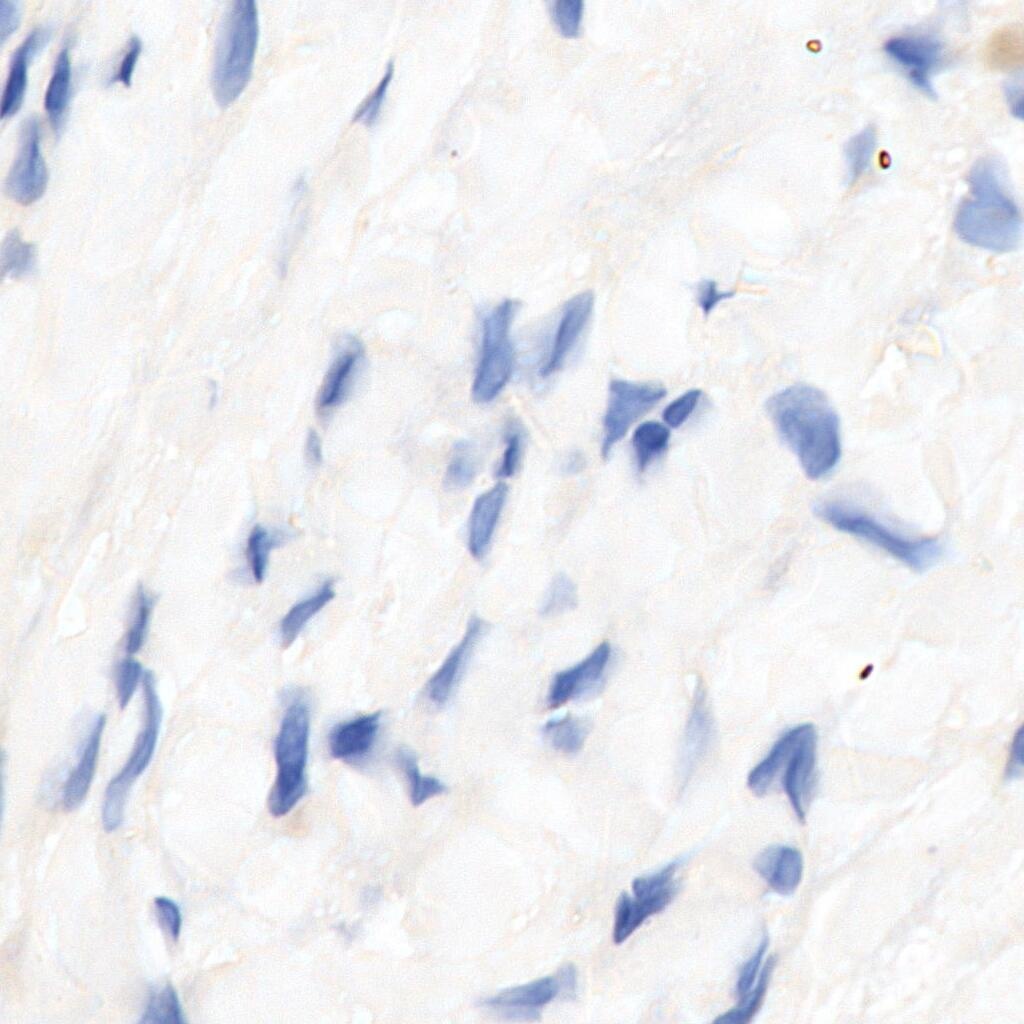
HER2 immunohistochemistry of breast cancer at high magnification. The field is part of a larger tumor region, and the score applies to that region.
The region is negative for HER2 by immunohistochemistry (score 0).